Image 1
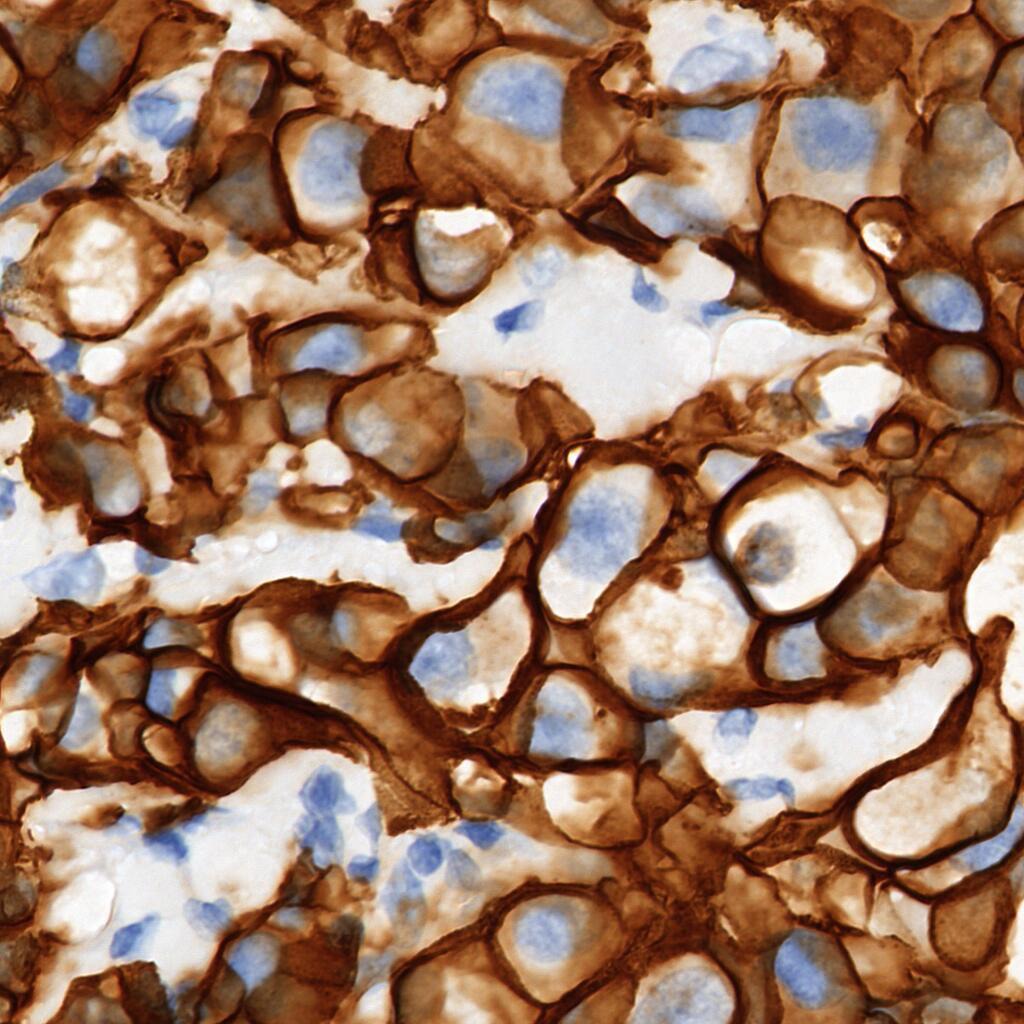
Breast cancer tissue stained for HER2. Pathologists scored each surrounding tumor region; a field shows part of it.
The region scores 3+, a score defined as strong, complete circumferential membrane staining in more than 10% of tumor cells. The result is positive.
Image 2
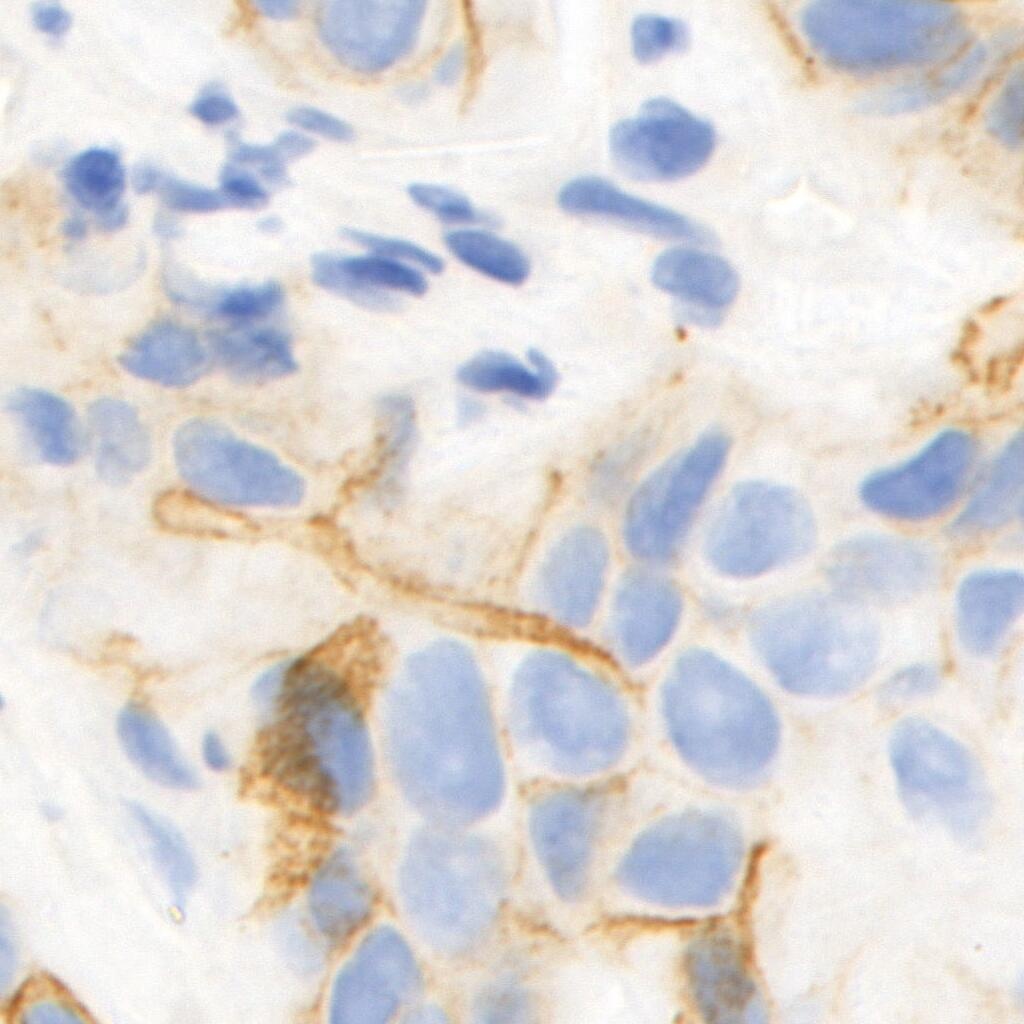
HER2 score of the region: 2+ (equivocal).
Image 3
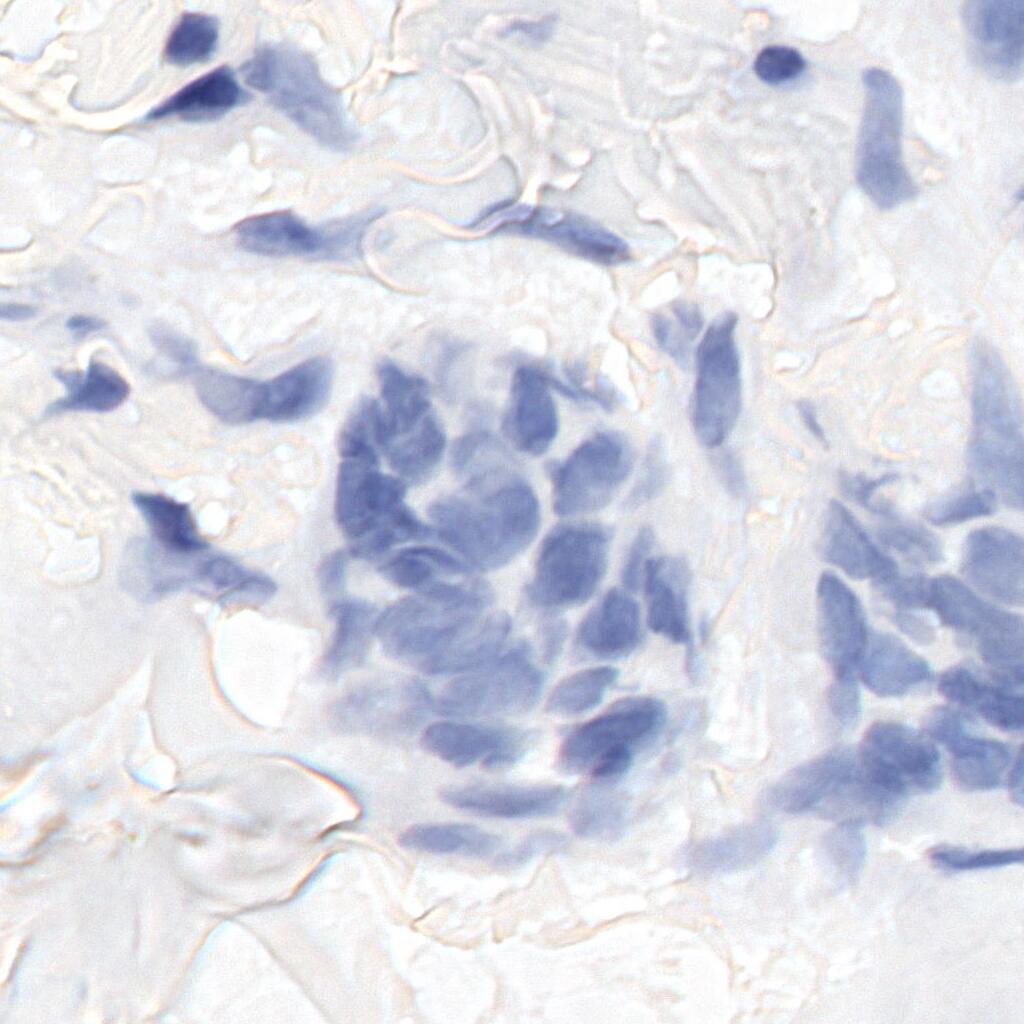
IHC score of the tumor region: 0 (negative).
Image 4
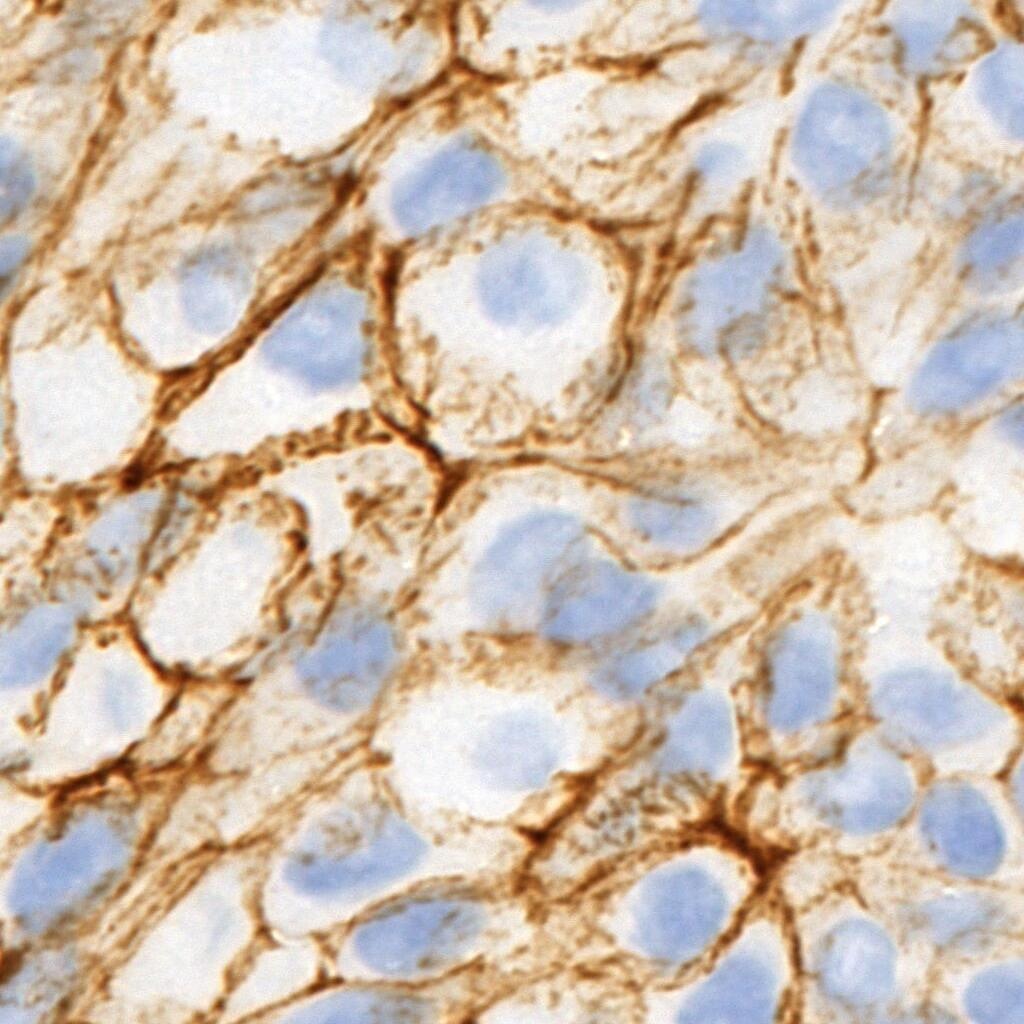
The region scores 2+, which is equivocal.